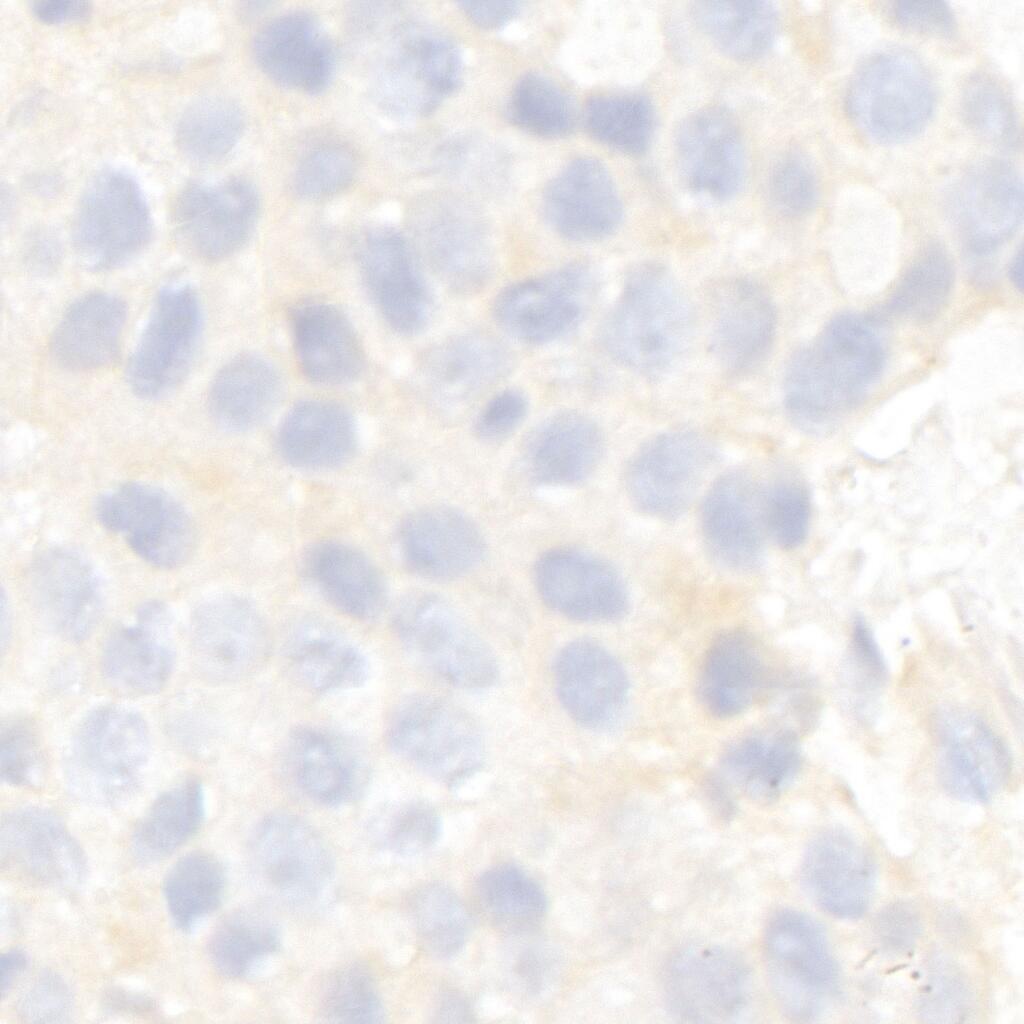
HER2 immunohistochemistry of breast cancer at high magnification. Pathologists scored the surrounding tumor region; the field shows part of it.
Region's HER2 IHC score: 0
Interpretation: negative